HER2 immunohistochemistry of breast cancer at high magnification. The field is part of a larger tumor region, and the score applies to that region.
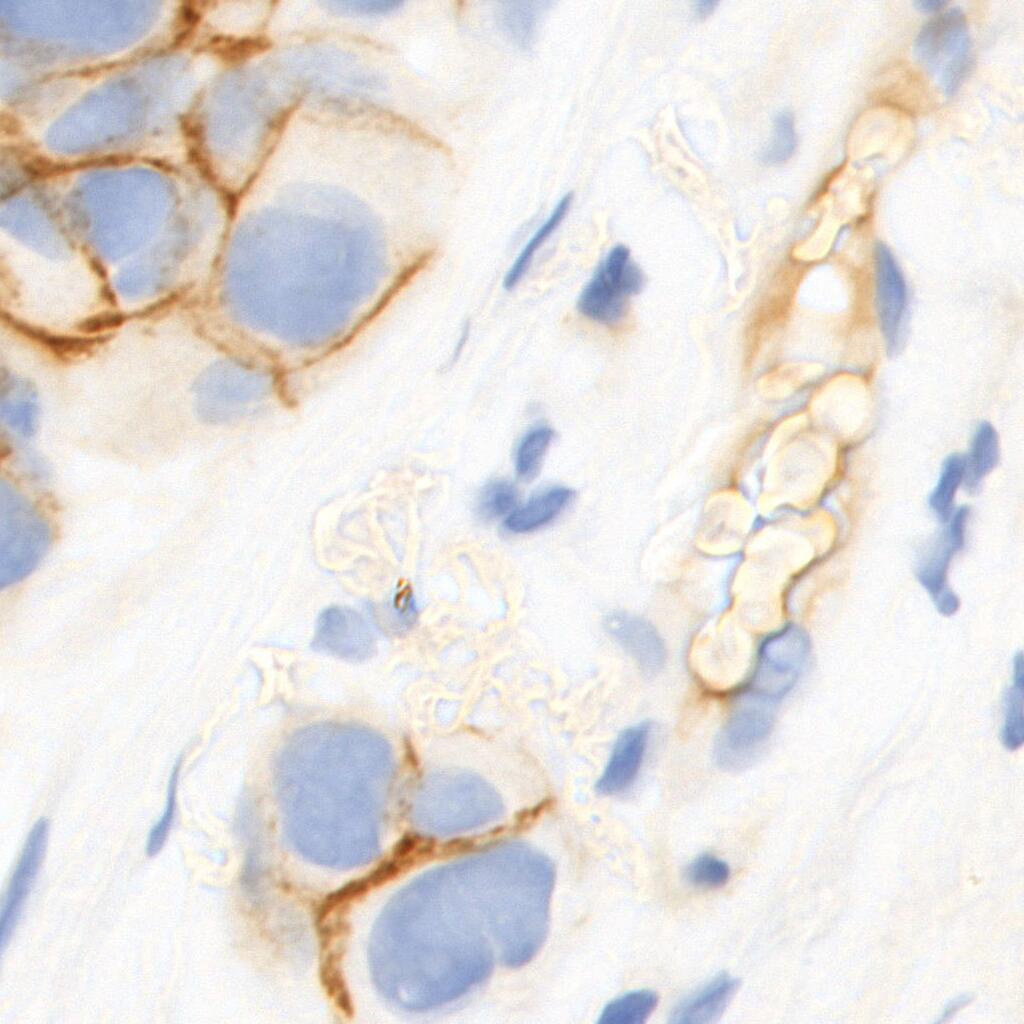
Region's HER2 IHC score: 1+
Interpretation: negative